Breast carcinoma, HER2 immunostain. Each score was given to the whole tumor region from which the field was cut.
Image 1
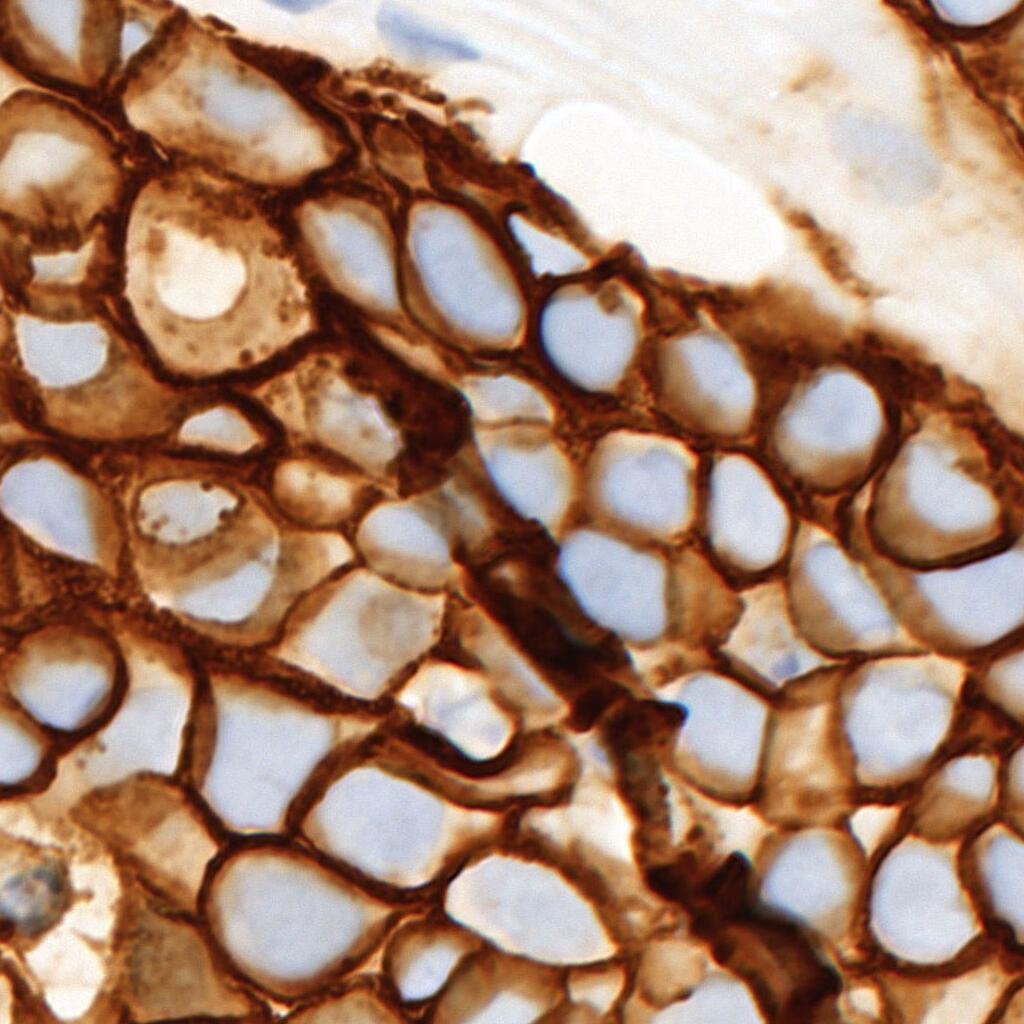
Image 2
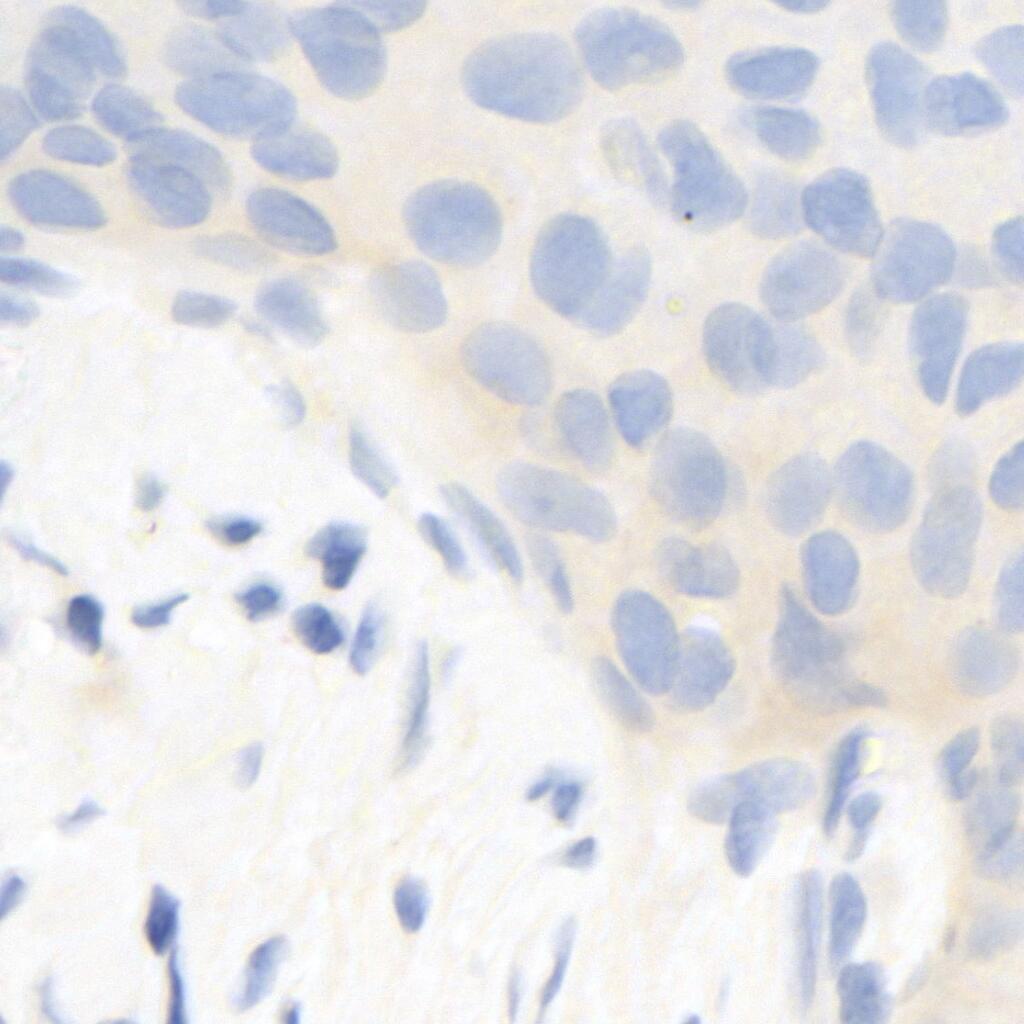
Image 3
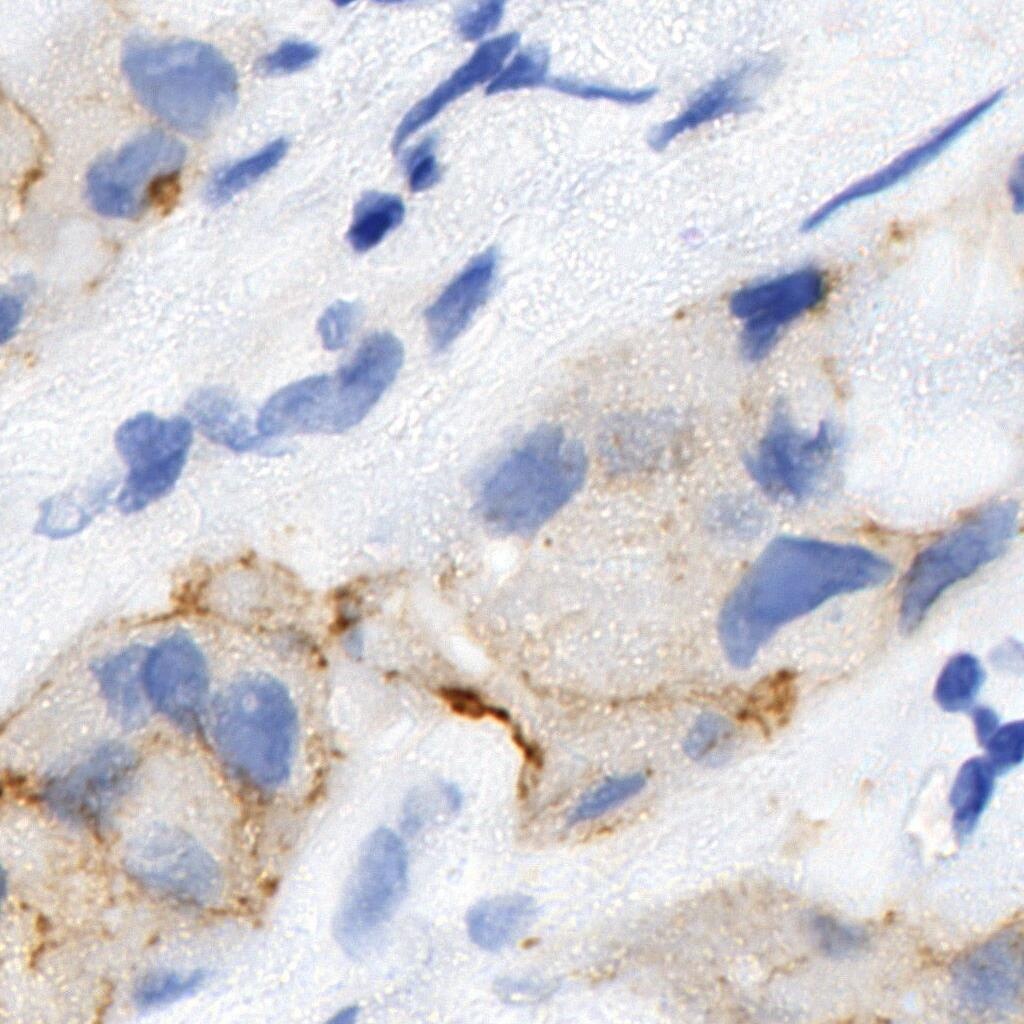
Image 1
{"region_her2_score": "3+", "interpretation": "positive"}
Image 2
{"region_her2_ihc_score": "0", "interpretation": "negative"}
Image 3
{"region_her2_ihc_score": "2+", "interpretation": "equivocal"}